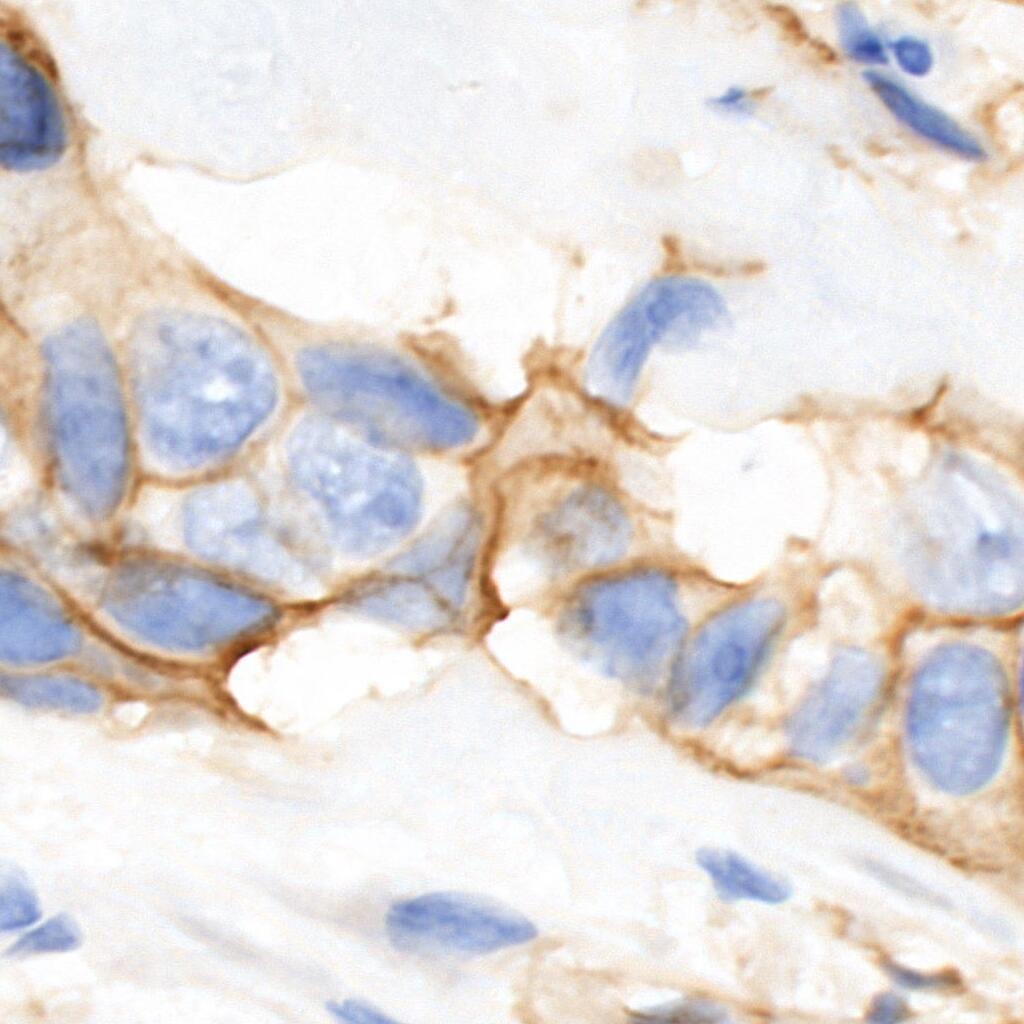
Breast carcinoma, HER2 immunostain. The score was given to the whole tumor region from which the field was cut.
Region's HER2 IHC score: 2+
Interpretation: equivocal